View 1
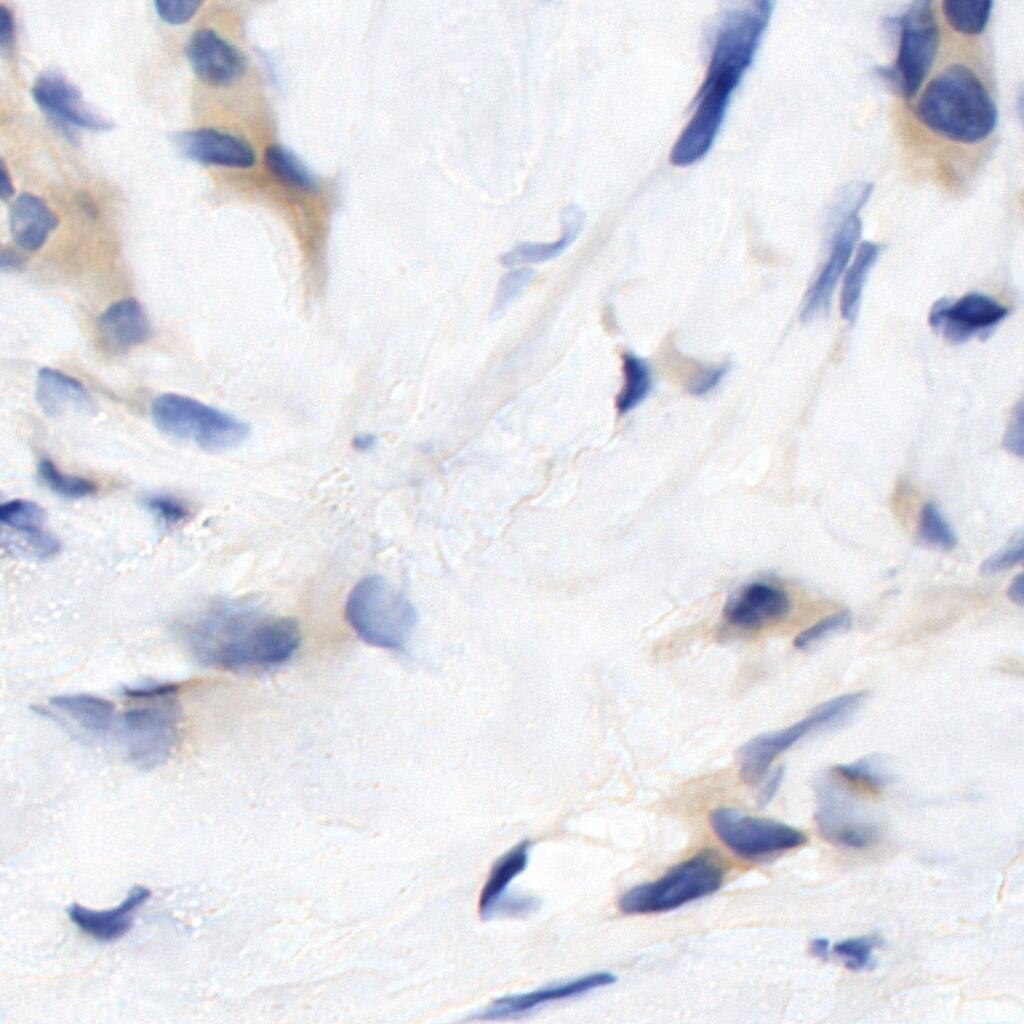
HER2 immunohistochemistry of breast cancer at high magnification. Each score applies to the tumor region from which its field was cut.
The region scores 0, which is negative.
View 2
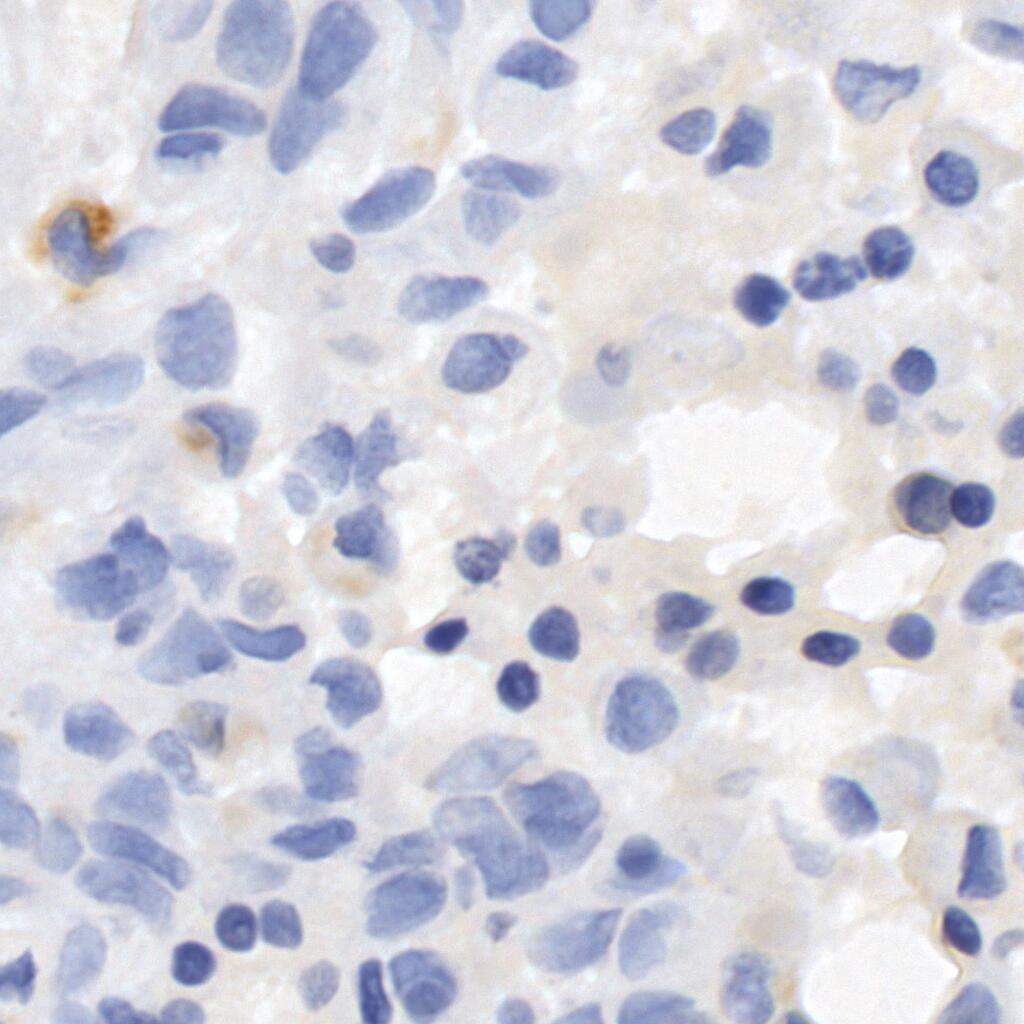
The region scores 0, which is negative.
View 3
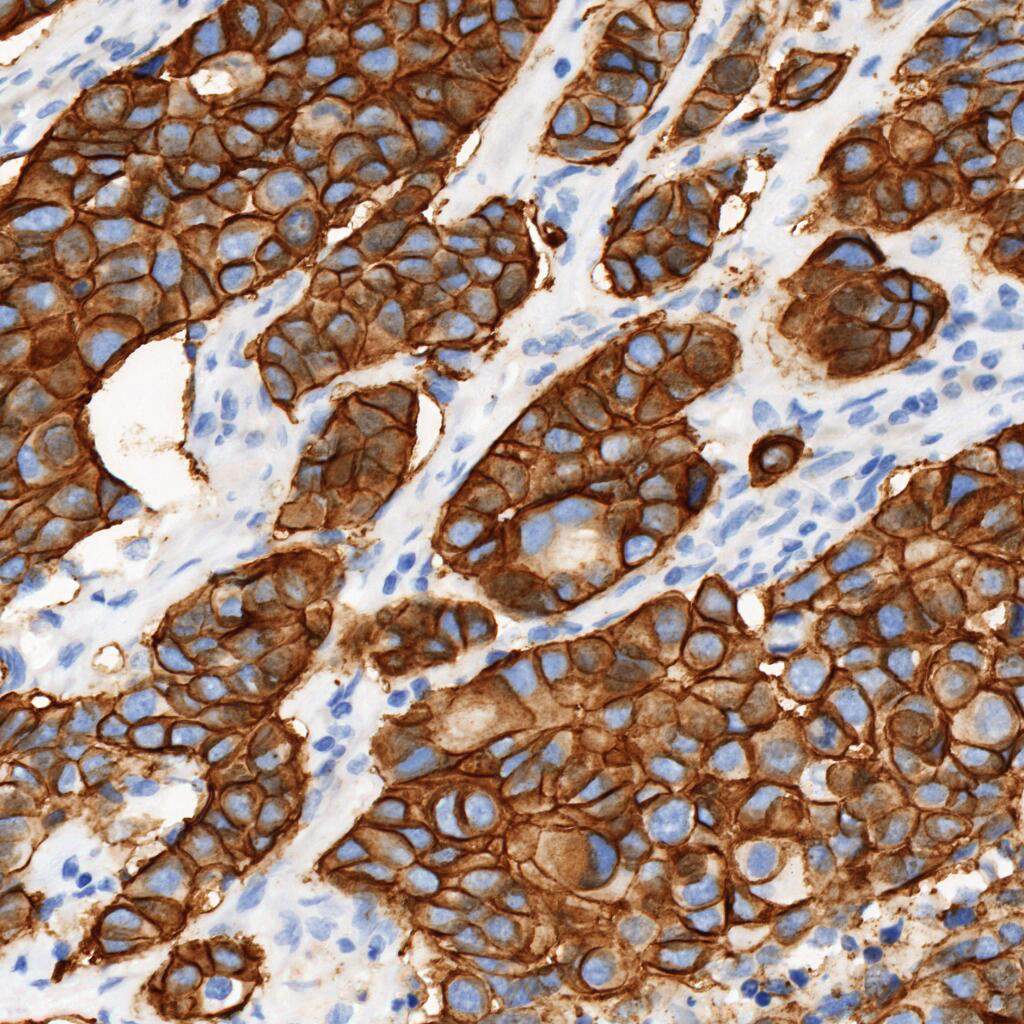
The region scores 3+, which is positive.
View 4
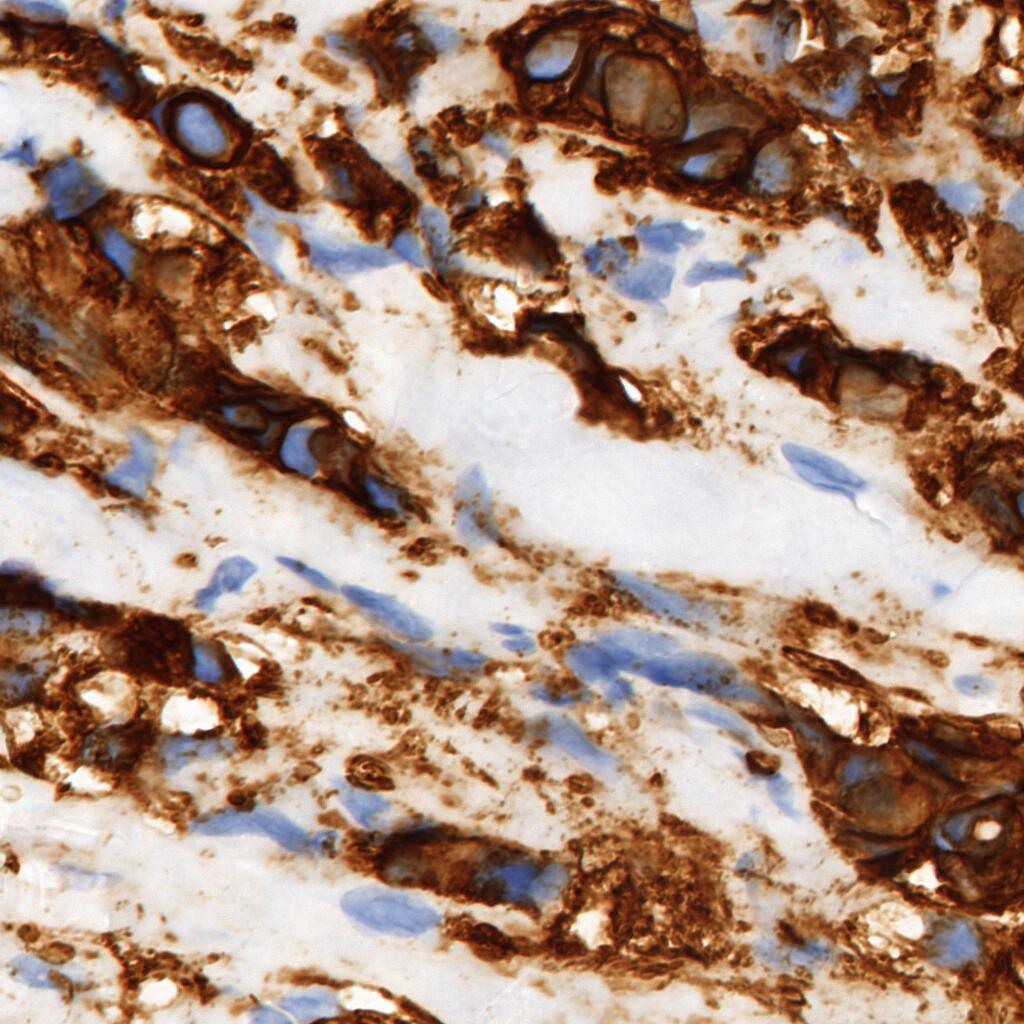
The region is positive for HER2 by immunohistochemistry (score 3+).